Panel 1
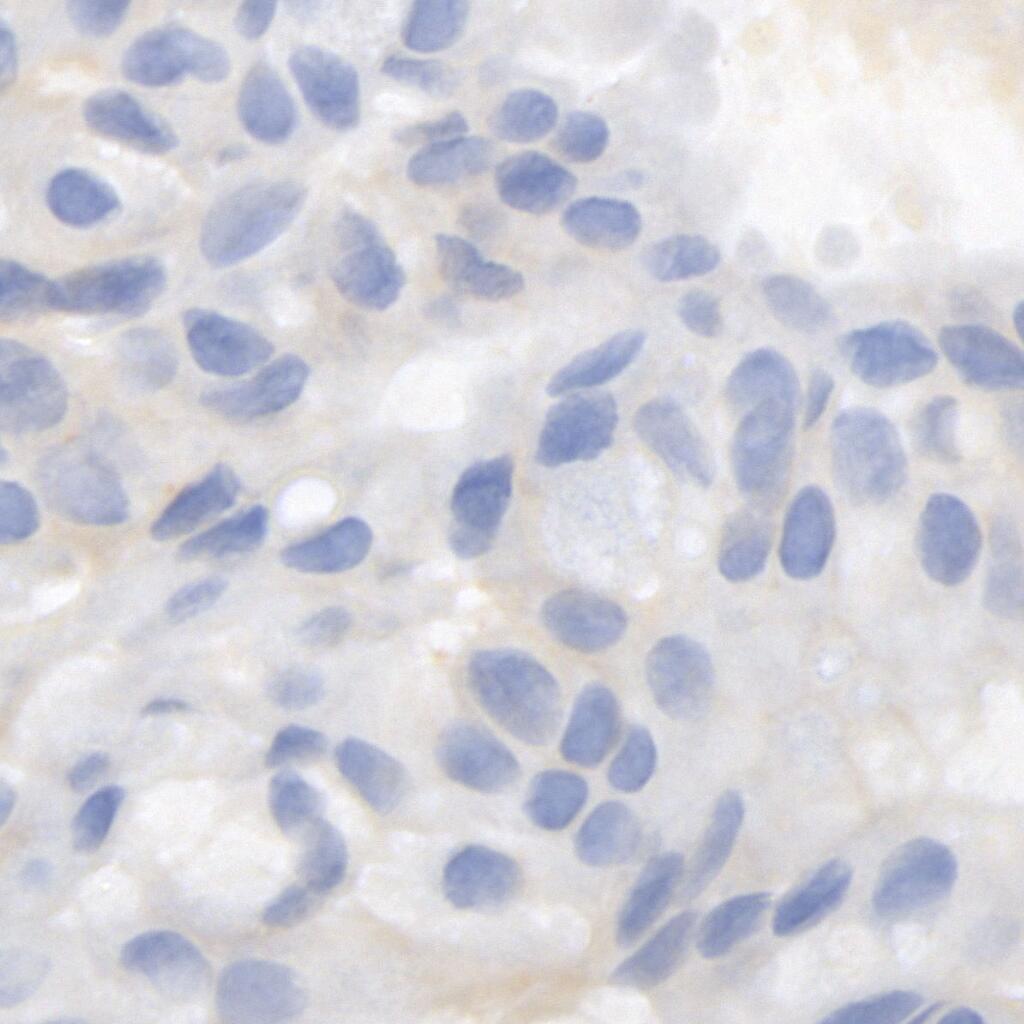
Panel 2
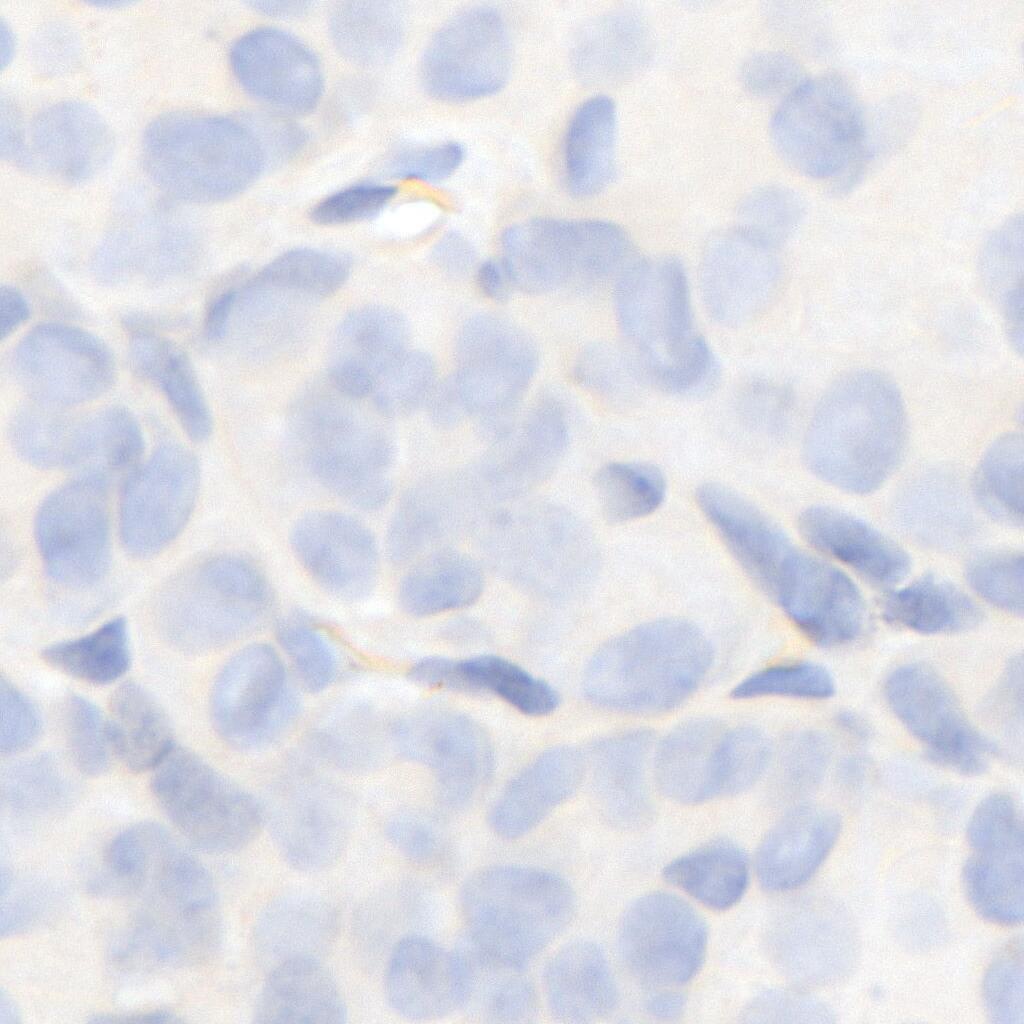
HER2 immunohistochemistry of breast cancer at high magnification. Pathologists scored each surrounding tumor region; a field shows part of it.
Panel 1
{"region_her2_score": "0", "interpretation": "negative"}
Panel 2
{"region_her2_score": "0", "interpretation": "negative"}